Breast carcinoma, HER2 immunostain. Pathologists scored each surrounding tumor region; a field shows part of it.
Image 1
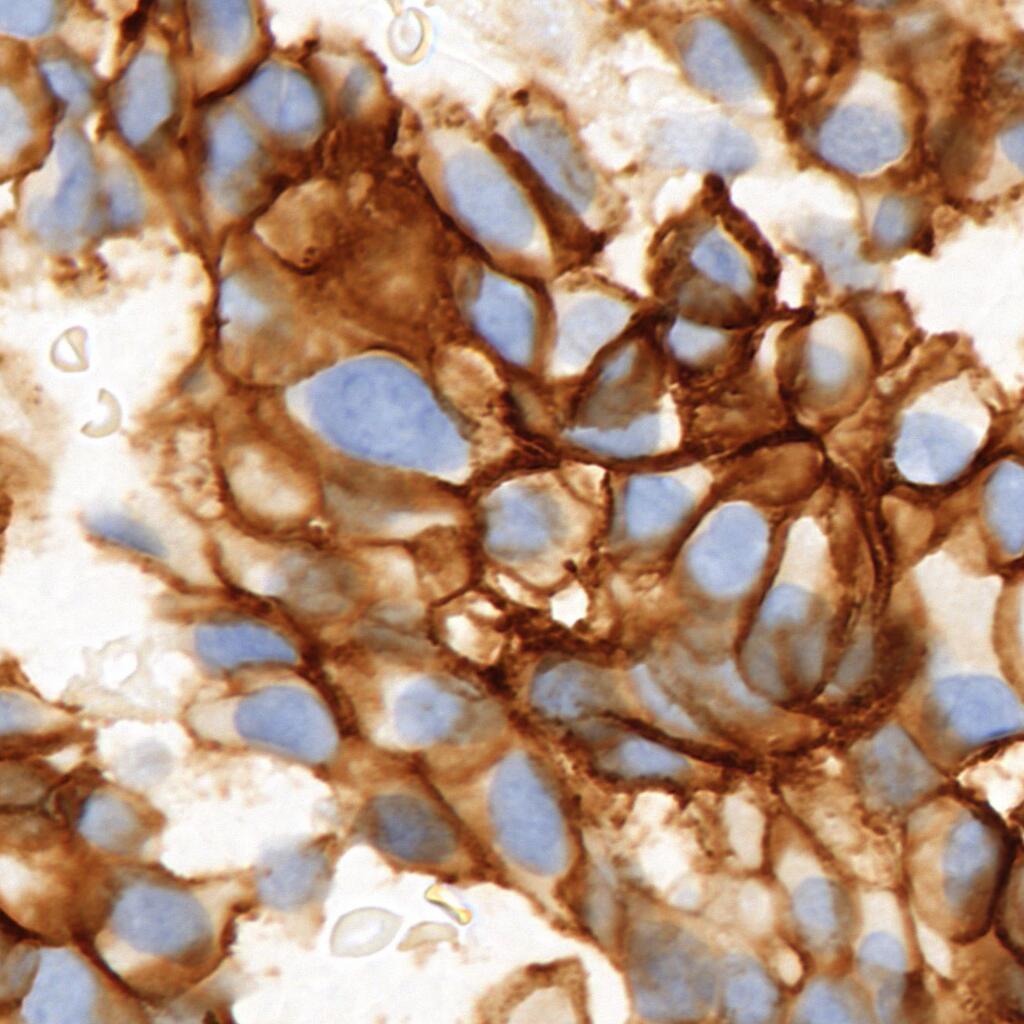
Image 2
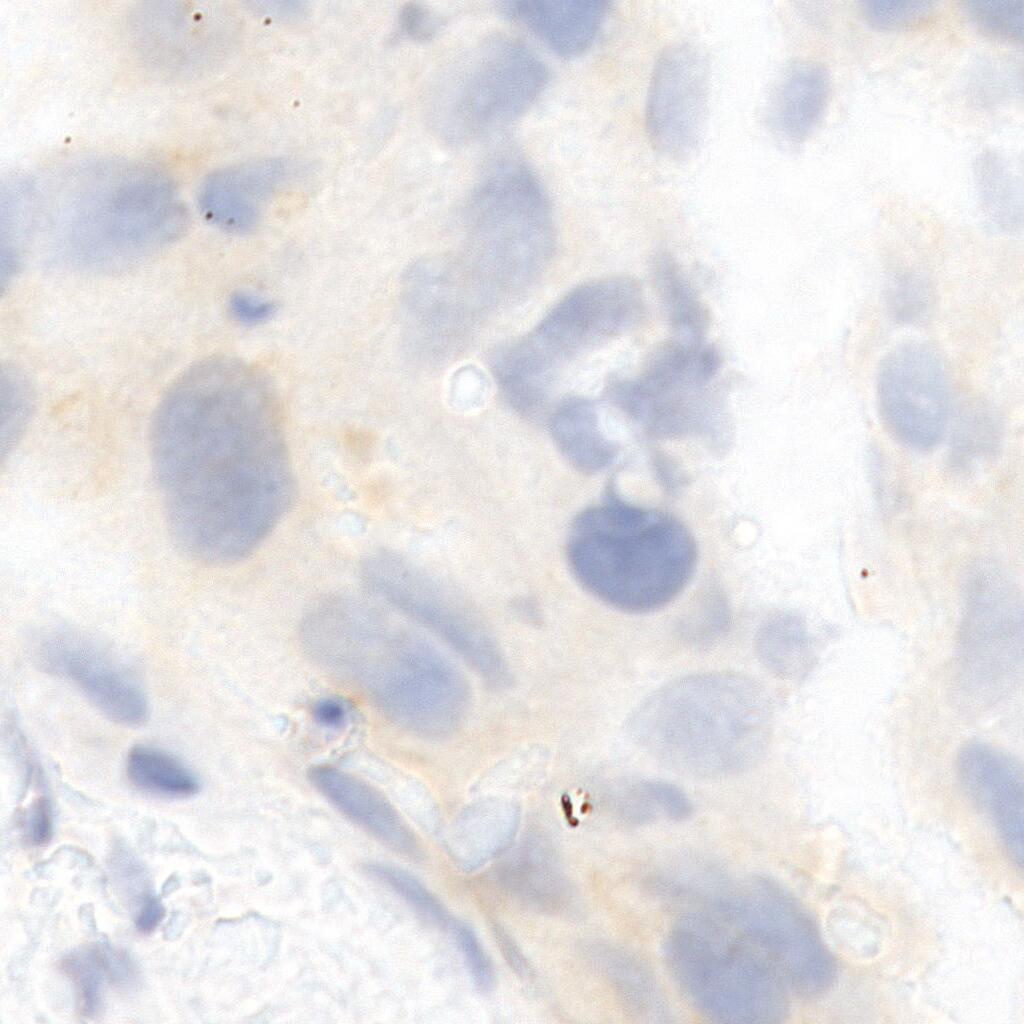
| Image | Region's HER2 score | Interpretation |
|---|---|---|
| 1 | 3+ | positive |
| 2 | 0 | negative |